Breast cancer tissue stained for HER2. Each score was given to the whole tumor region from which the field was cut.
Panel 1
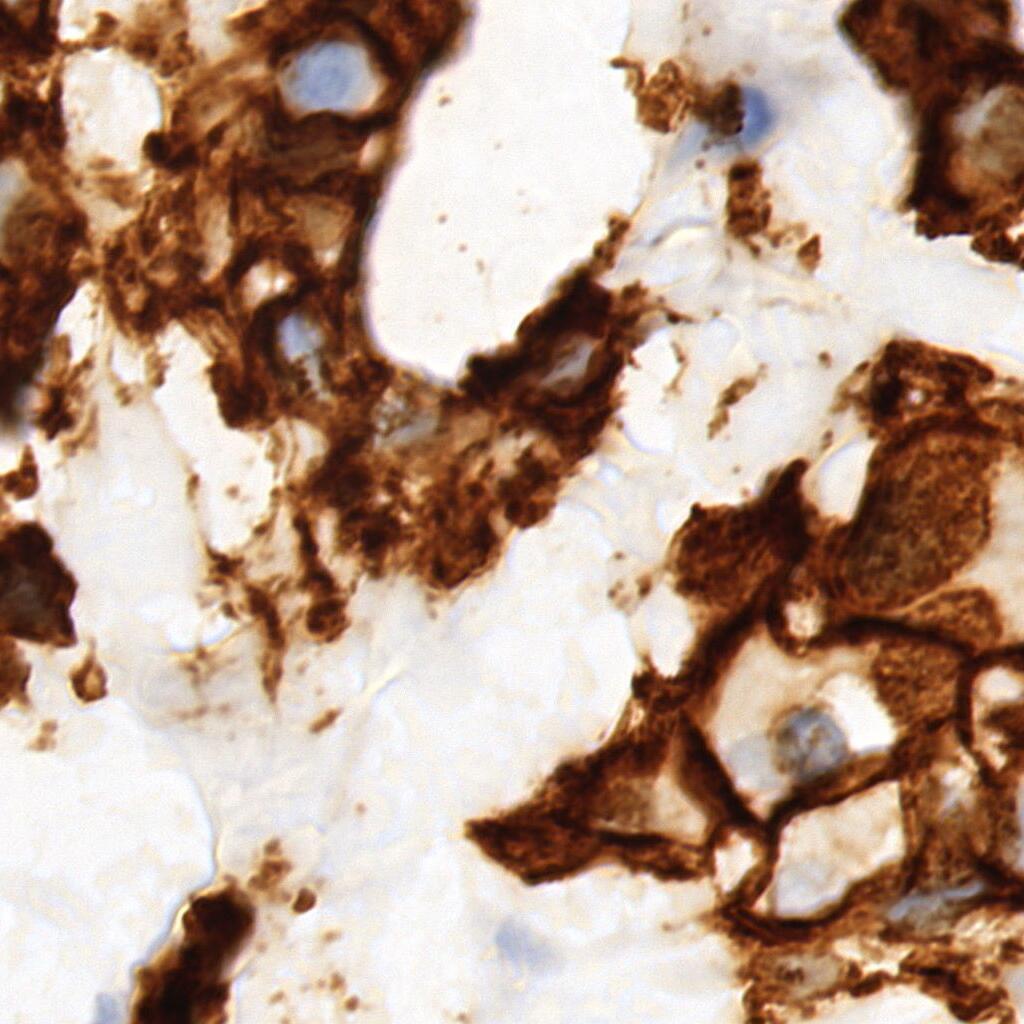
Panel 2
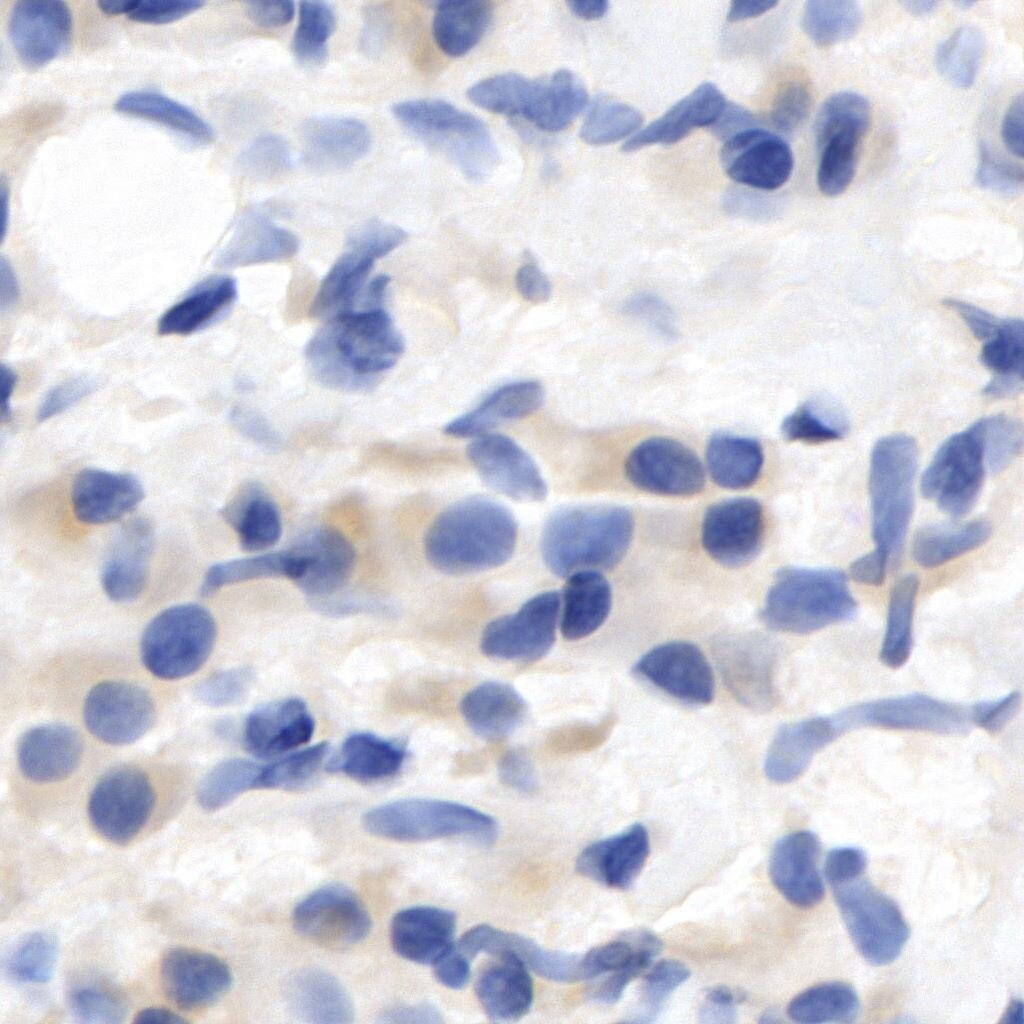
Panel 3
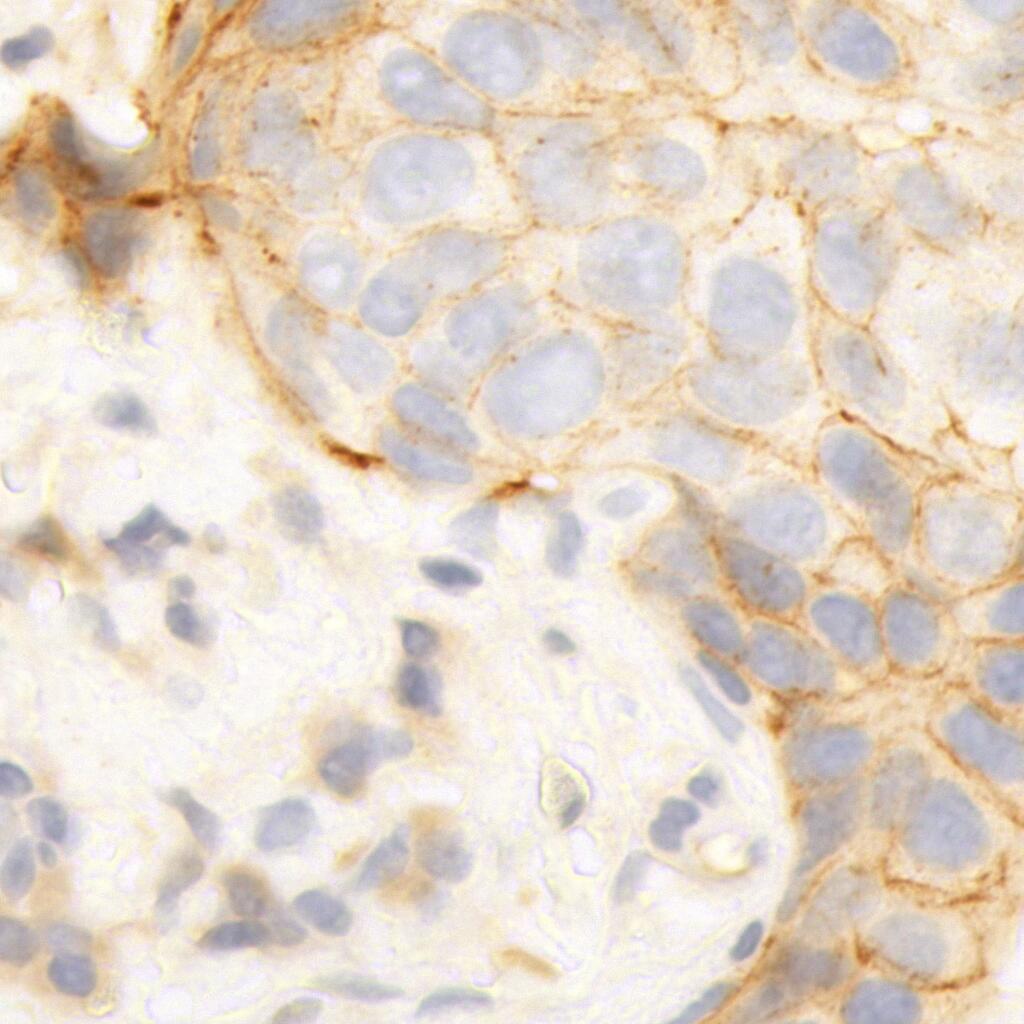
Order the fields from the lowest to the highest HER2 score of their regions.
Panel 2 (0), Panel 3 (1+), Panel 1 (3+).
Panel 1: positive.
Panel 2: negative.
Panel 3: negative.